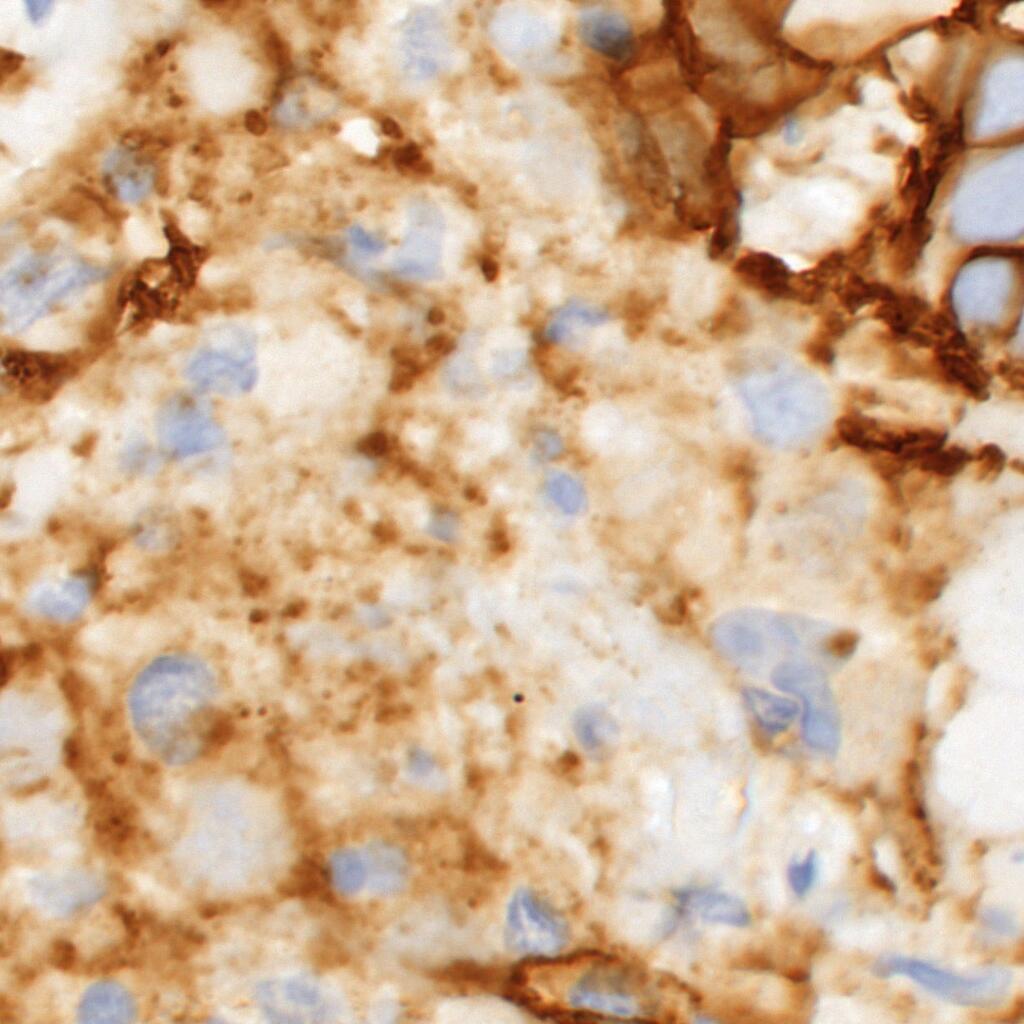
HER2 immunohistochemistry of breast cancer at high magnification.
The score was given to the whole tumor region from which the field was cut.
HER2 score of the region: 3+, positive. This score means intense, complete circumferential membrane staining in over 10% of tumor cells.